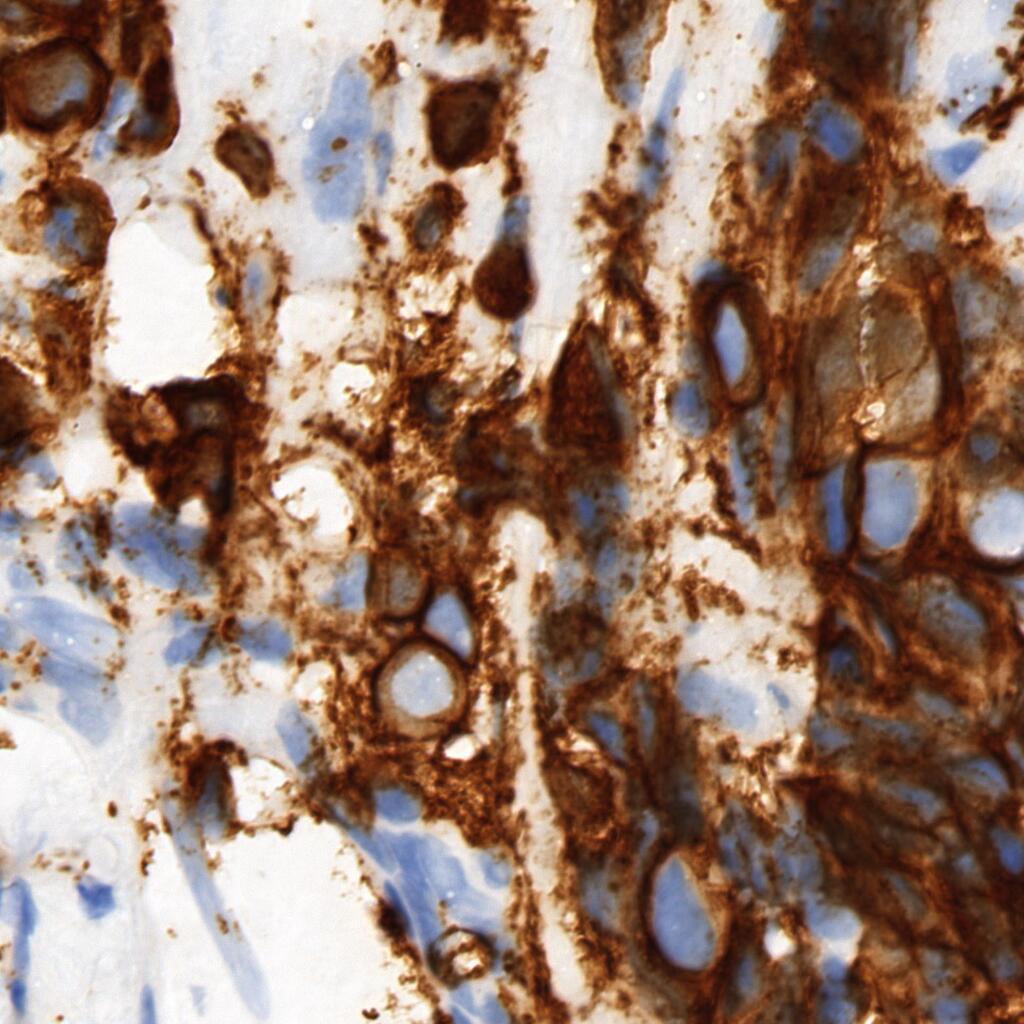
Breast carcinoma, HER2 immunostain.
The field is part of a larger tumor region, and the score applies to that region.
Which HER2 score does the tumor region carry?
The region scores 3+, which is positive.